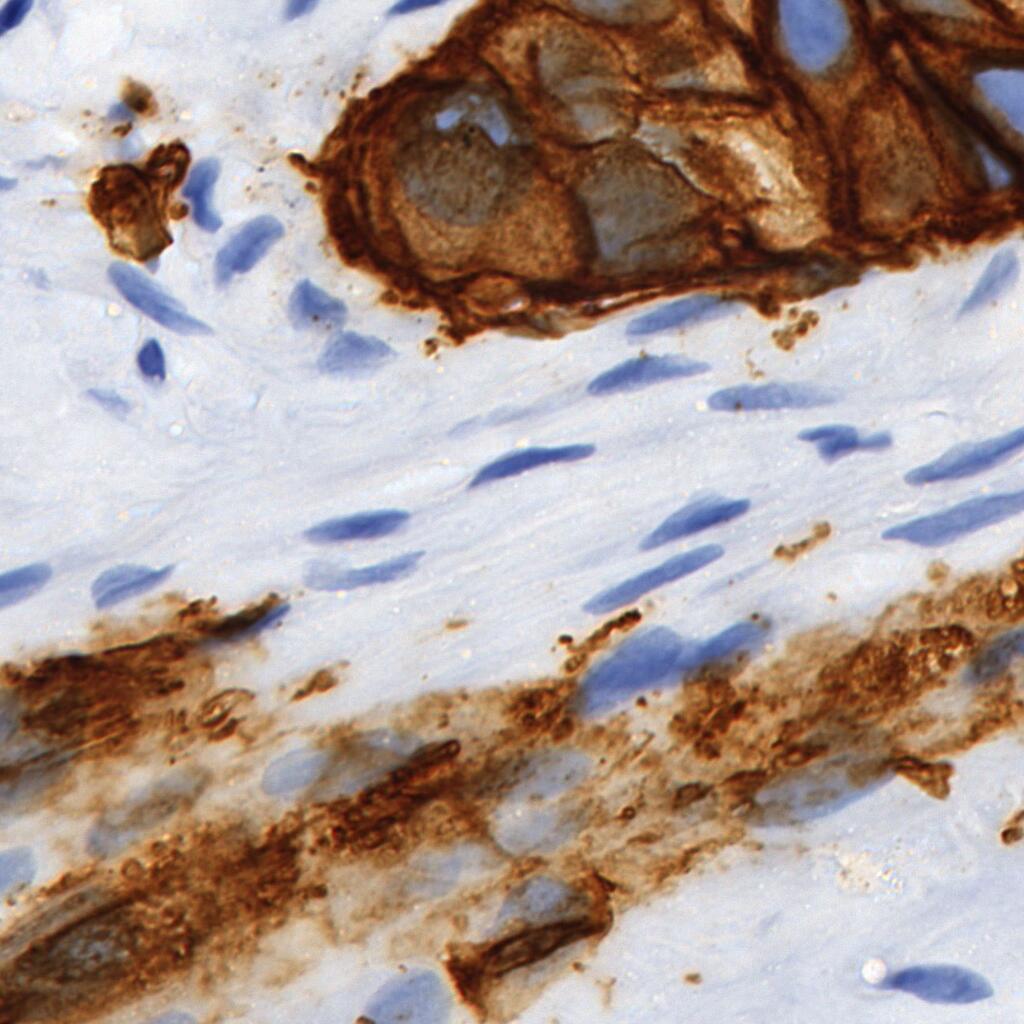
HER2 IHC of a breast tumor.
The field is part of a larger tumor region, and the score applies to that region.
{"region_her2_score": "3+", "interpretation": "positive"}